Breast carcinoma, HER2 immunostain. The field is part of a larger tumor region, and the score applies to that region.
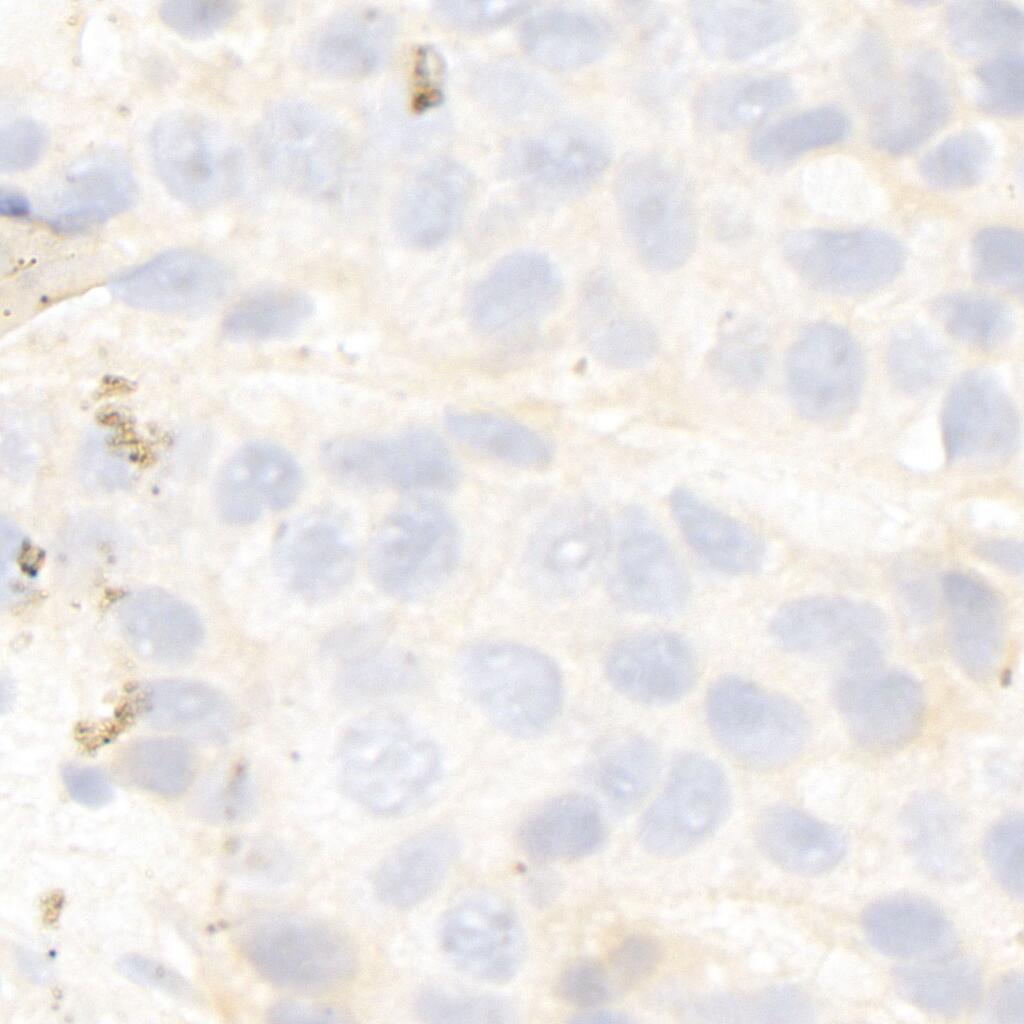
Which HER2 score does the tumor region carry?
HER2 score of the region: 0 (negative).